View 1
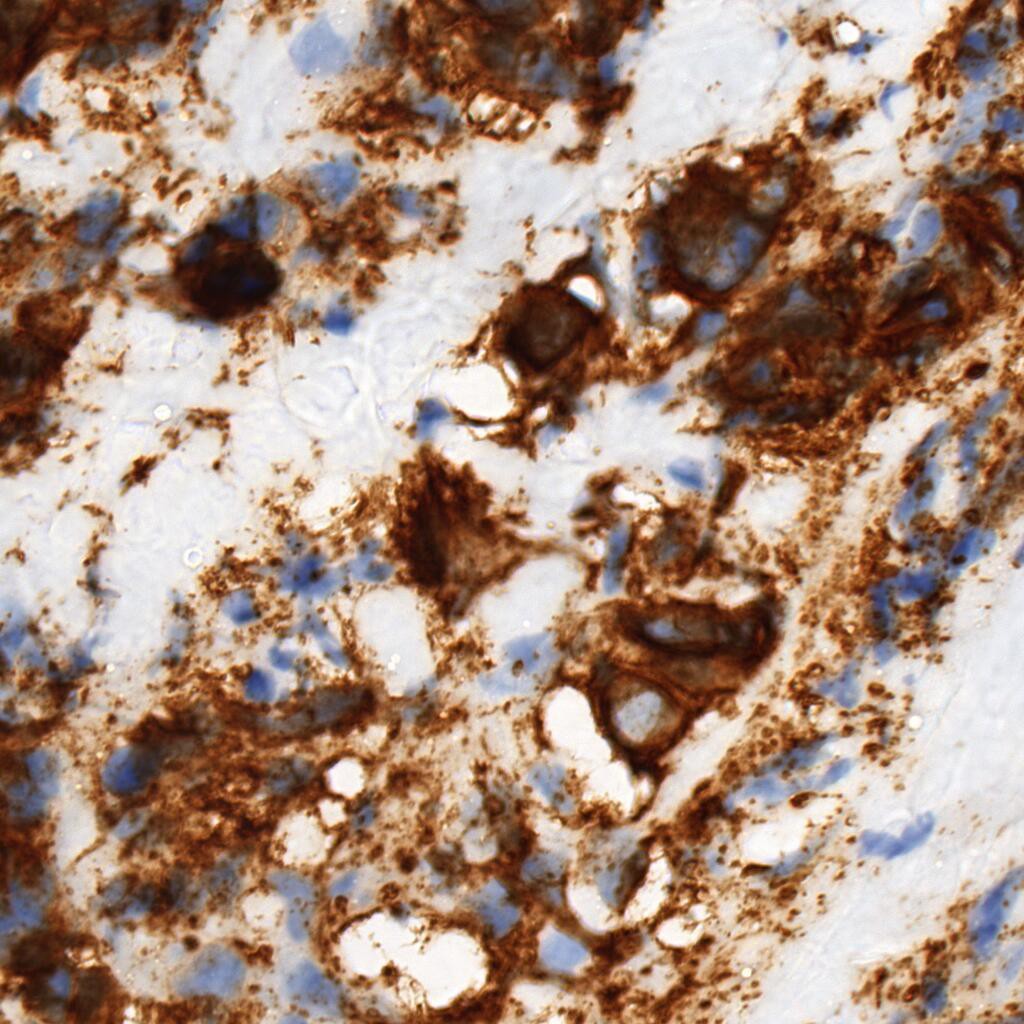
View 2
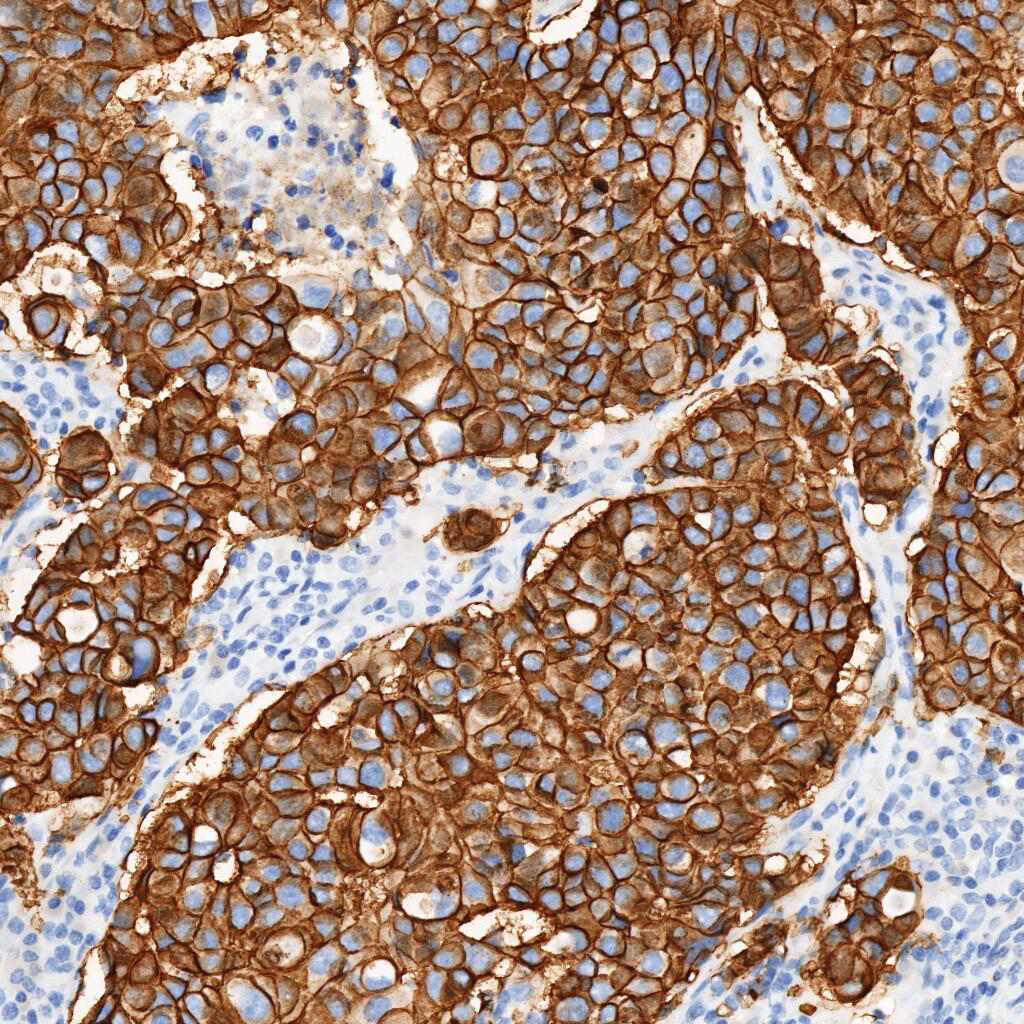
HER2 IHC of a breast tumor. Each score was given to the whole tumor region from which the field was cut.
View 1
The region is positive for HER2 by immunohistochemistry (score 3+). One field does not decide a patient's score, which is read over all tumor cells in the specimen.
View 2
IHC score of the tumor region: 3+, positive.